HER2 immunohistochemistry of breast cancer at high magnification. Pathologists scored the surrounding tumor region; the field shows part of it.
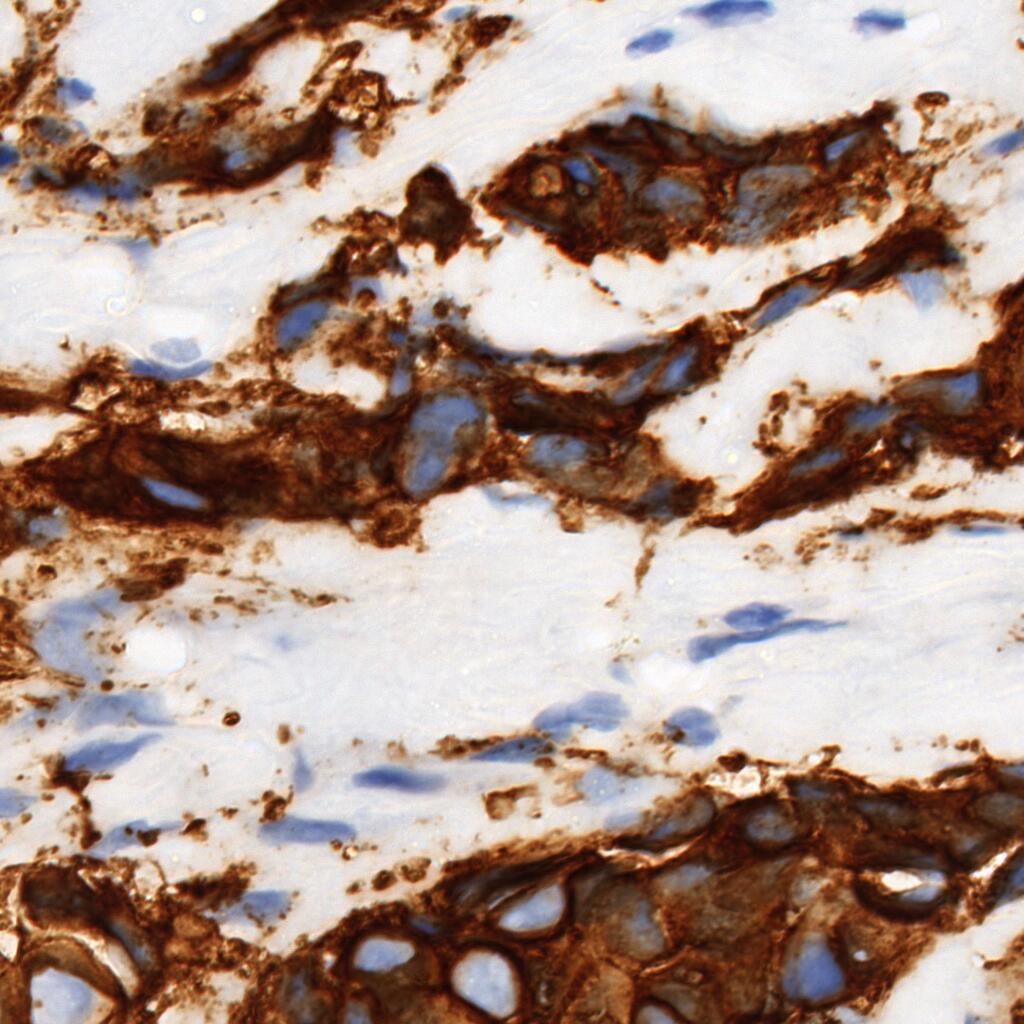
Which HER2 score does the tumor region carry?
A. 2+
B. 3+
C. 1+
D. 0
B. 3+